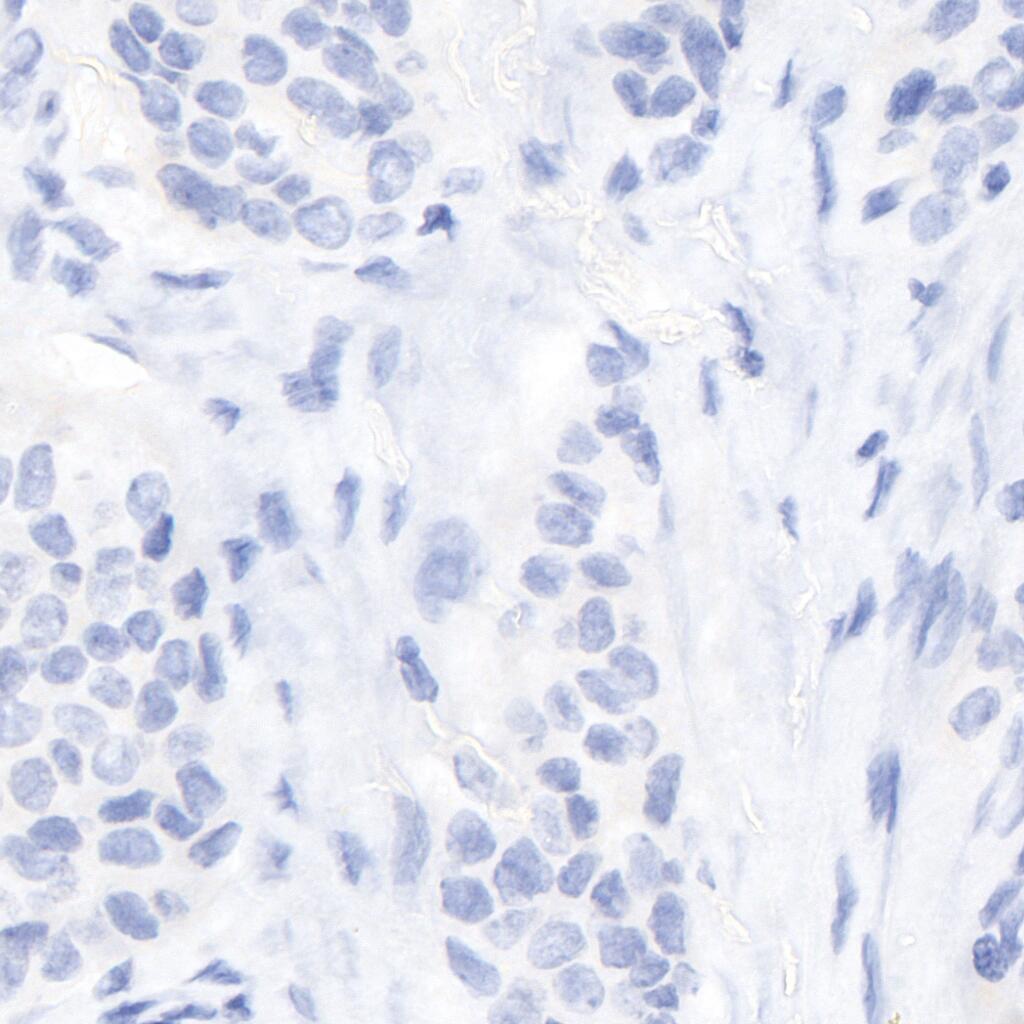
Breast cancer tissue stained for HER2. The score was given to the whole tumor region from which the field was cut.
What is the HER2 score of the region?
IHC score of the tumor region: 0, negative.